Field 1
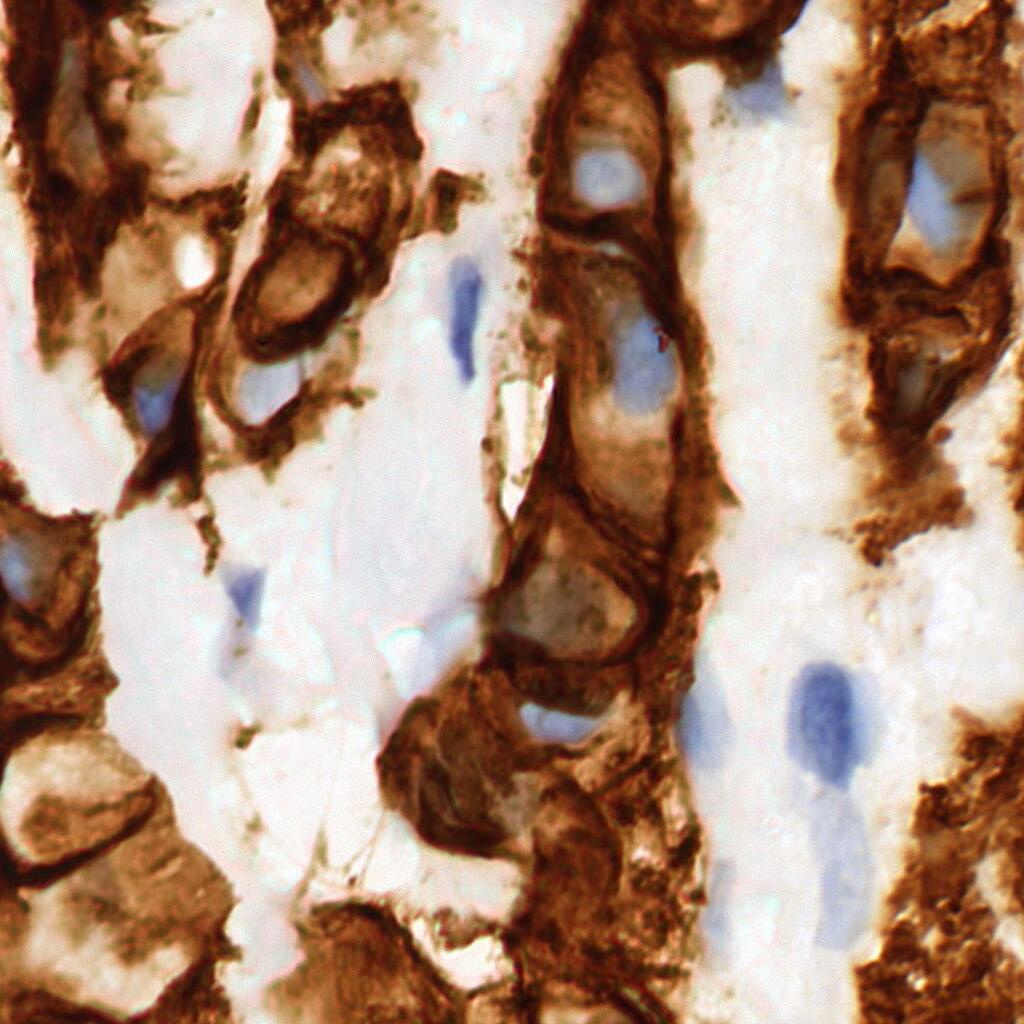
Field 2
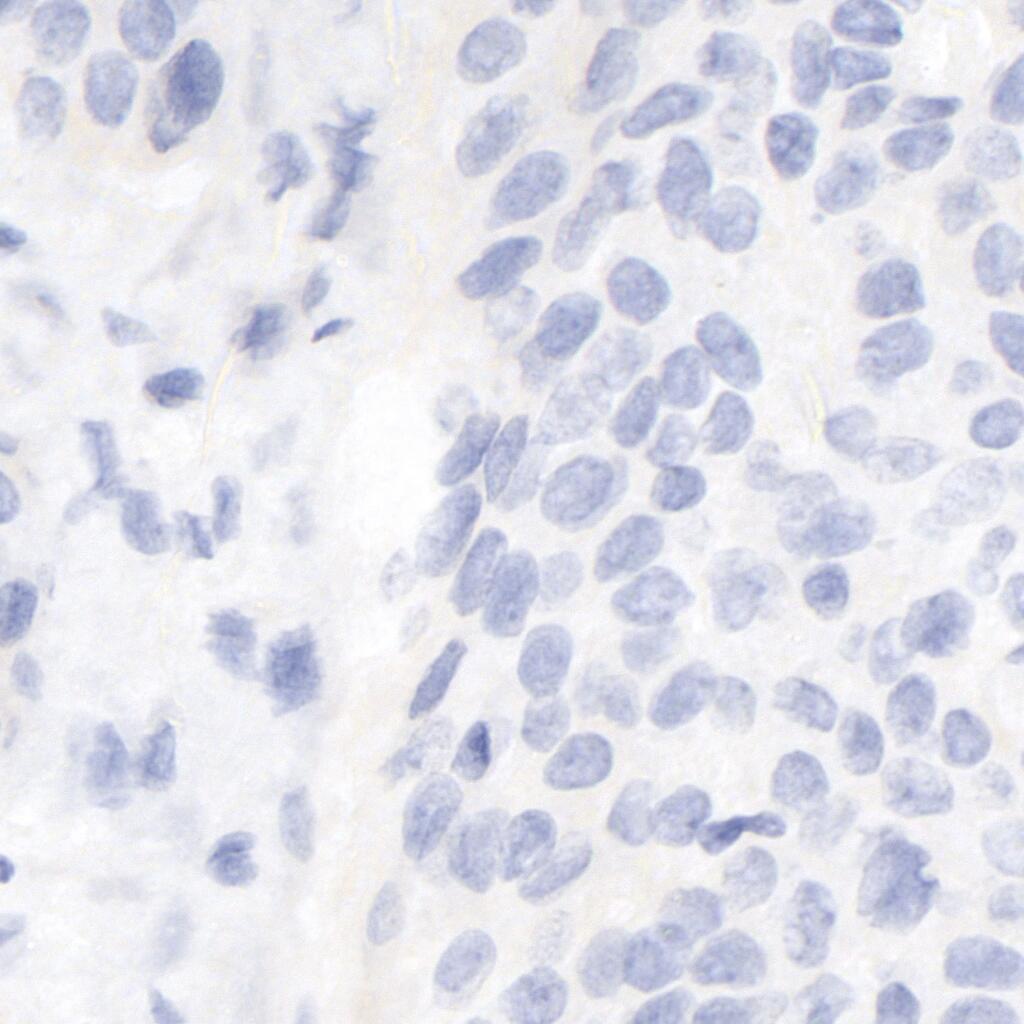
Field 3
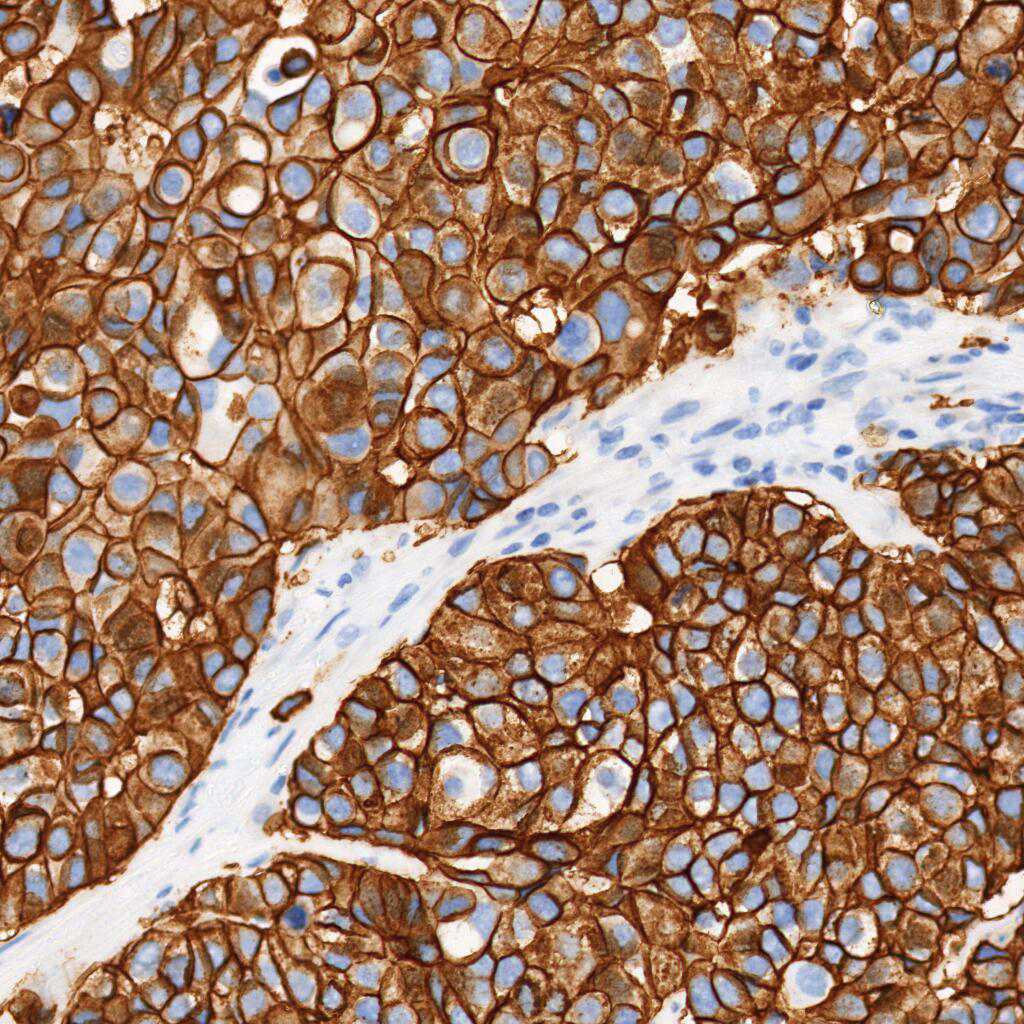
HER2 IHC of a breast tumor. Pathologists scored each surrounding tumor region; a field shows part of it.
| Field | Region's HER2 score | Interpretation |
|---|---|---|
| 1 | 3+ | positive |
| 2 | 0 | negative |
| 3 | 3+ | positive |